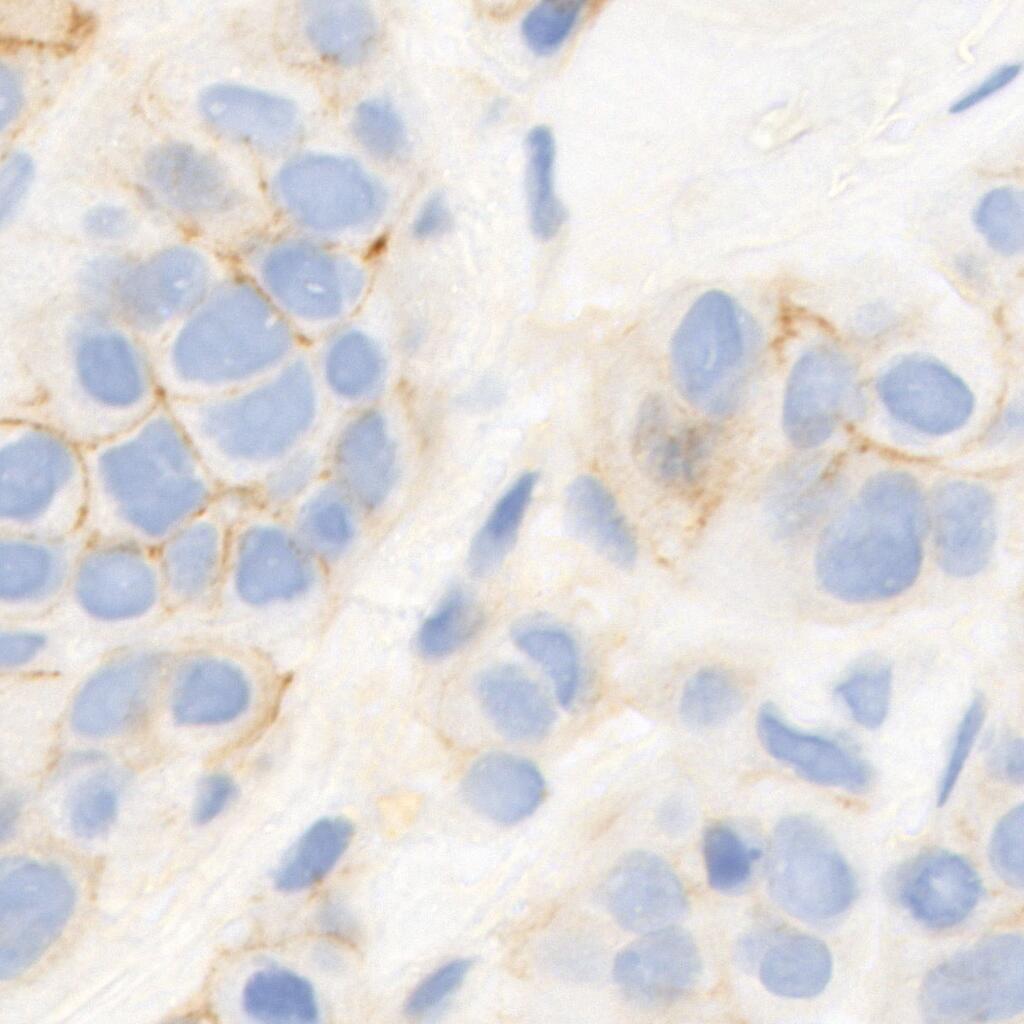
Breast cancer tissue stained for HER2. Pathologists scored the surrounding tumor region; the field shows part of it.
The region scores 1+, which is negative.